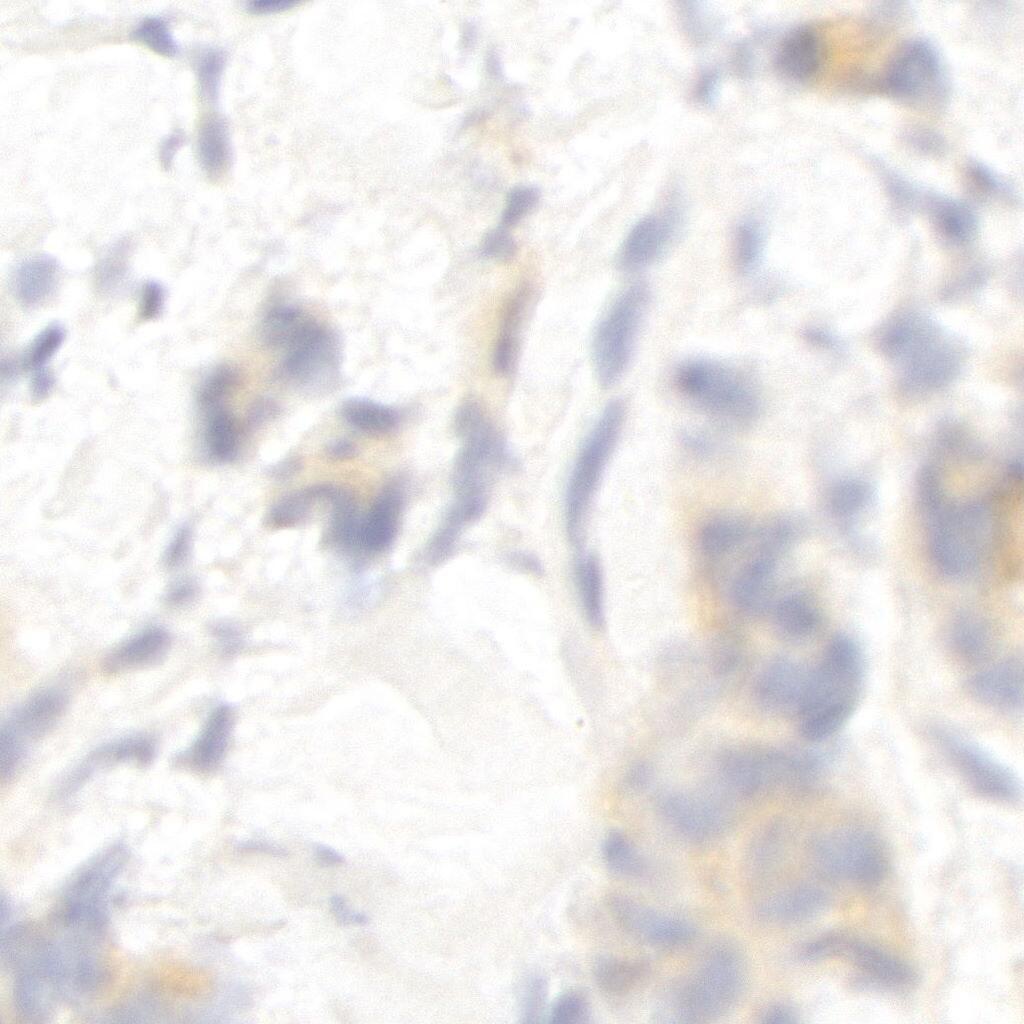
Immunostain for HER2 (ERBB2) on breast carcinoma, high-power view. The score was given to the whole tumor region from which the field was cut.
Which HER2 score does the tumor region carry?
The region scores 0, which is negative.